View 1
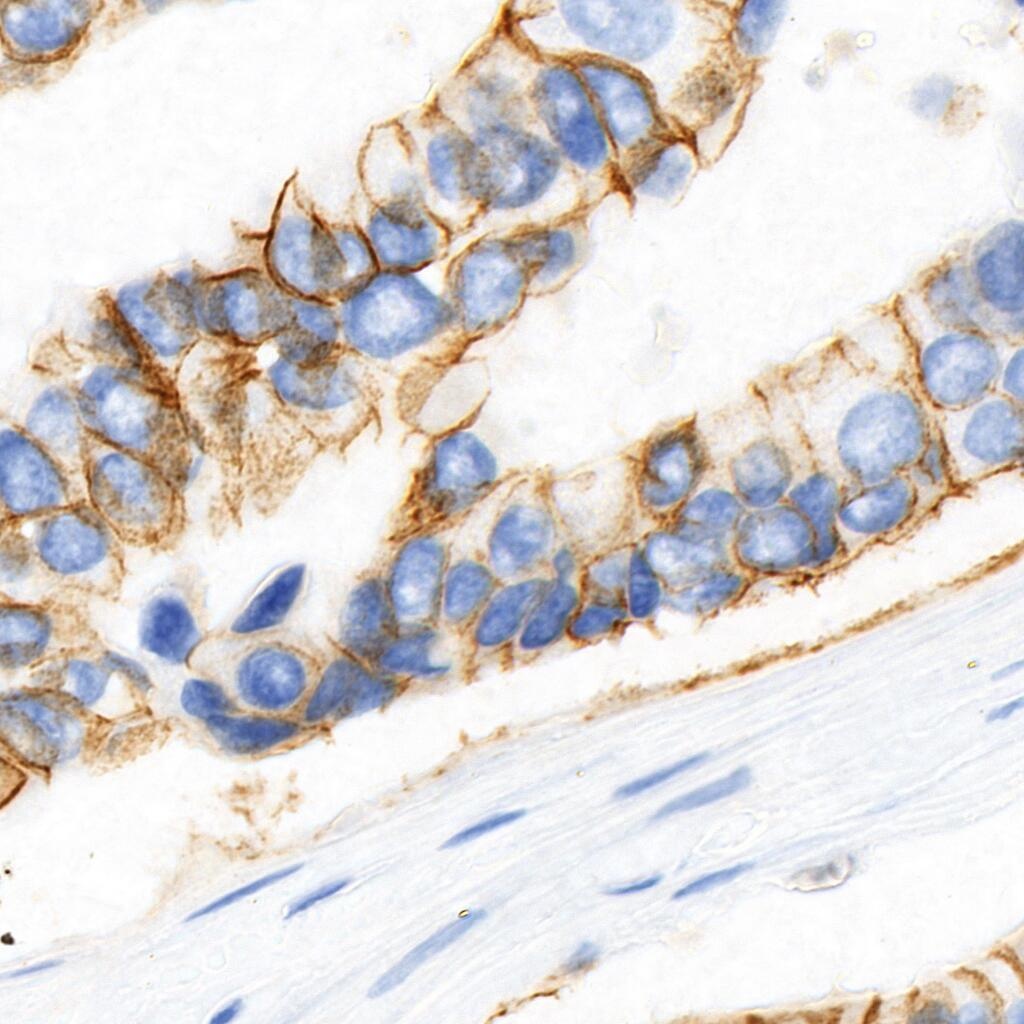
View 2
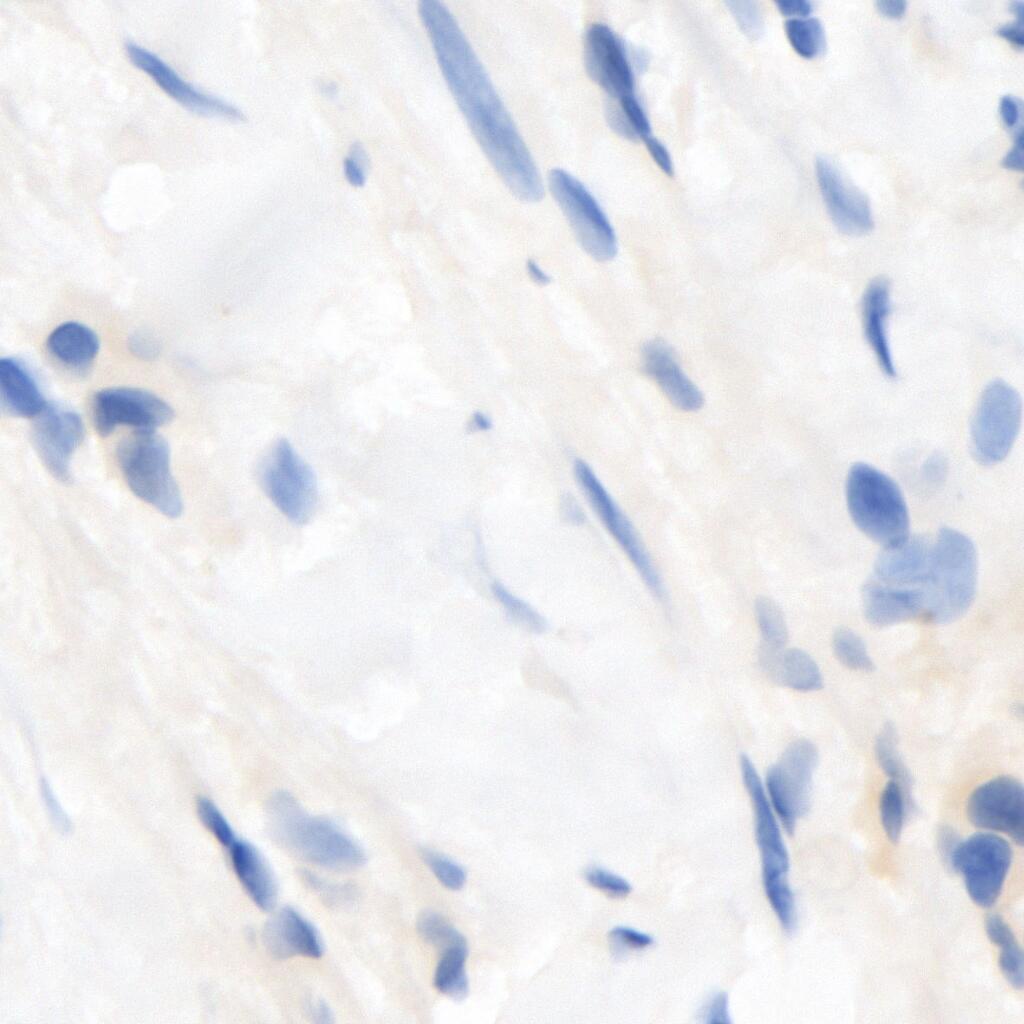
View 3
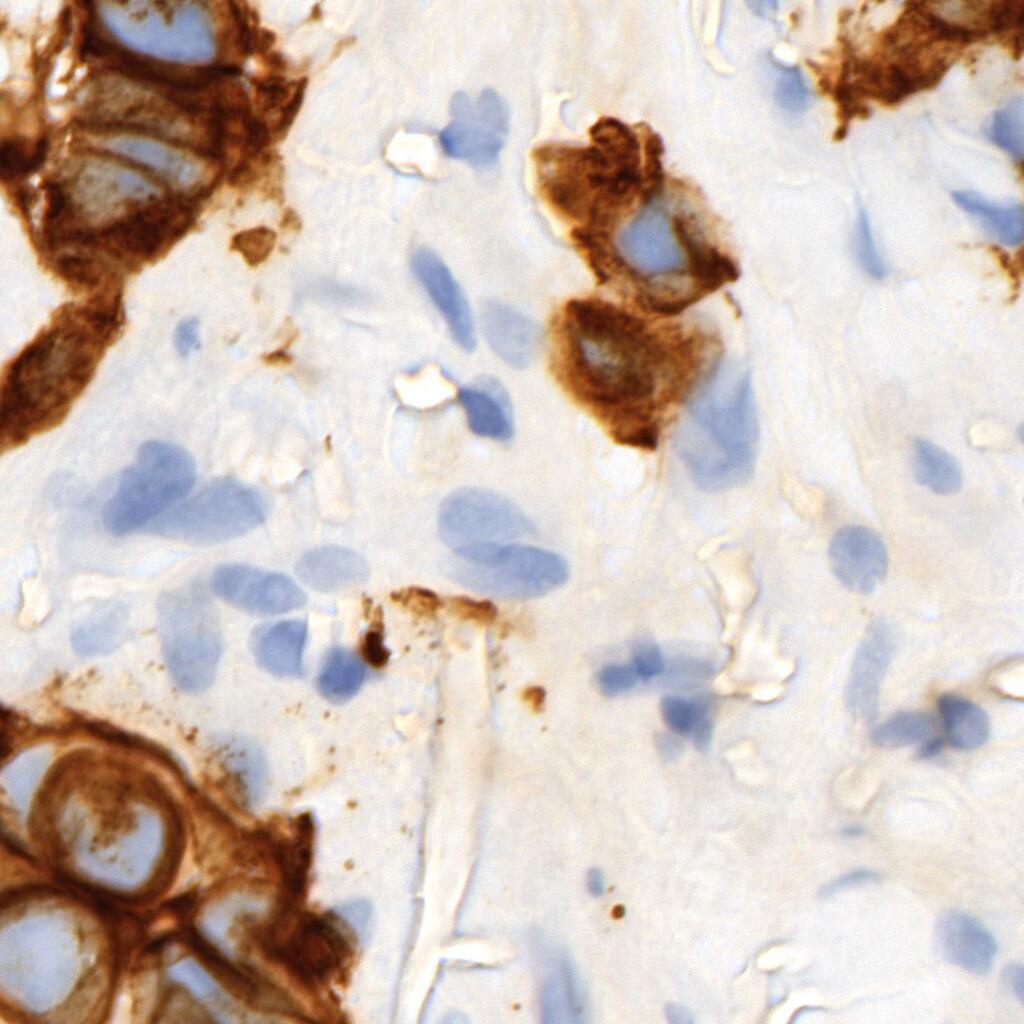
HER2 IHC of a breast tumor.
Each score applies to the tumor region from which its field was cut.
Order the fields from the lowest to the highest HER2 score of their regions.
View 2 (0), View 1 (2+), View 3 (3+).
View 1: equivocal.
View 2: negative.
View 3: positive.